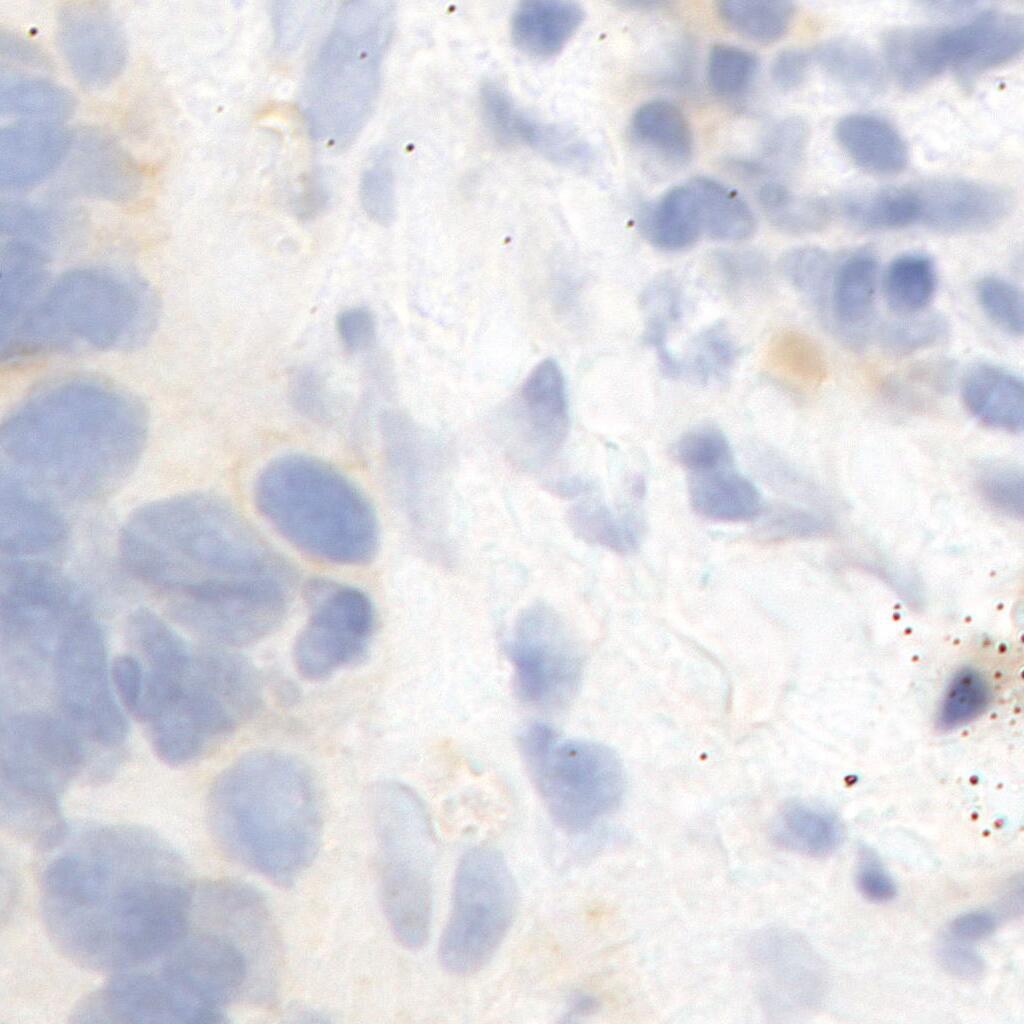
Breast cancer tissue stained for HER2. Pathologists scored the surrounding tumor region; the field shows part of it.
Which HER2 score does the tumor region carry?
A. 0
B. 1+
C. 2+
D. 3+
A. 0